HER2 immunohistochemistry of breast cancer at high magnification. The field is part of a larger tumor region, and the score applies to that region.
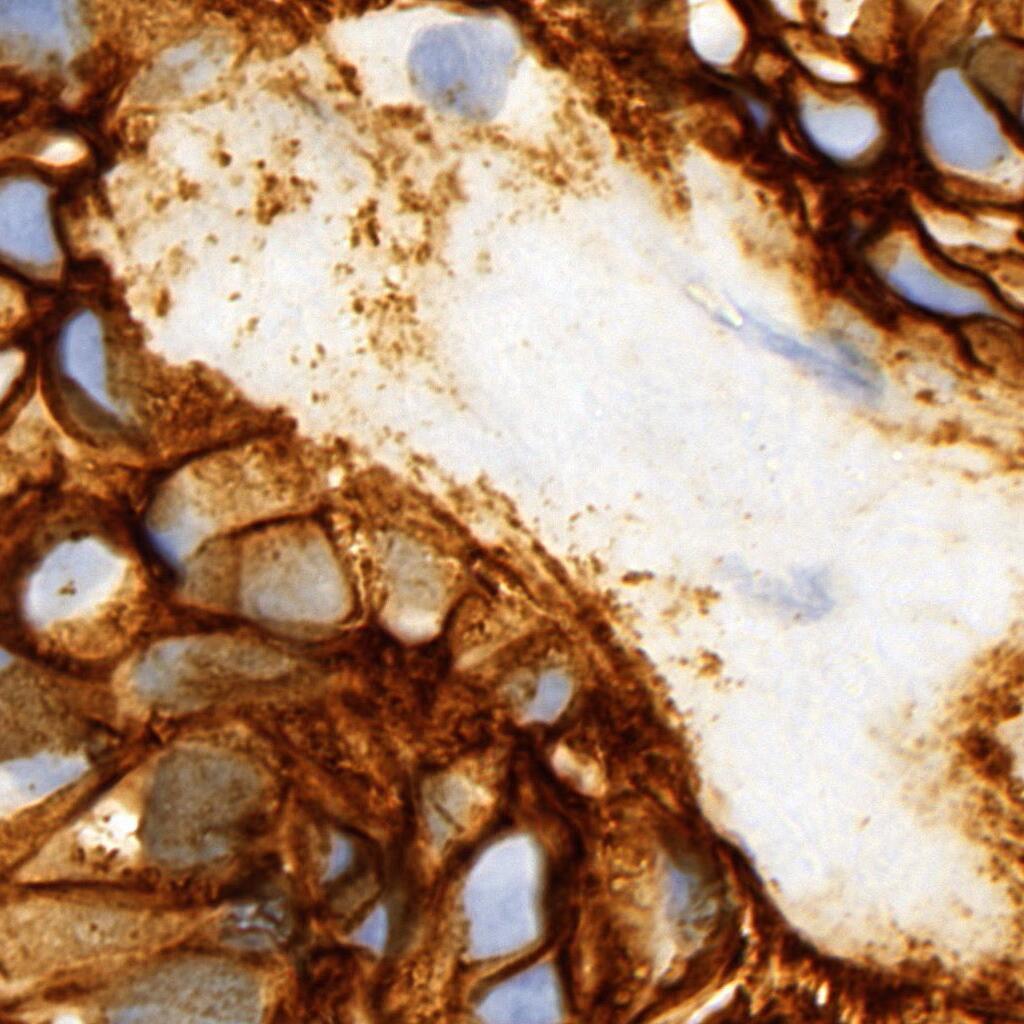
The region scores 3+, a score defined as strong, complete circumferential membrane staining in more than 10% of tumor cells. The result is positive.